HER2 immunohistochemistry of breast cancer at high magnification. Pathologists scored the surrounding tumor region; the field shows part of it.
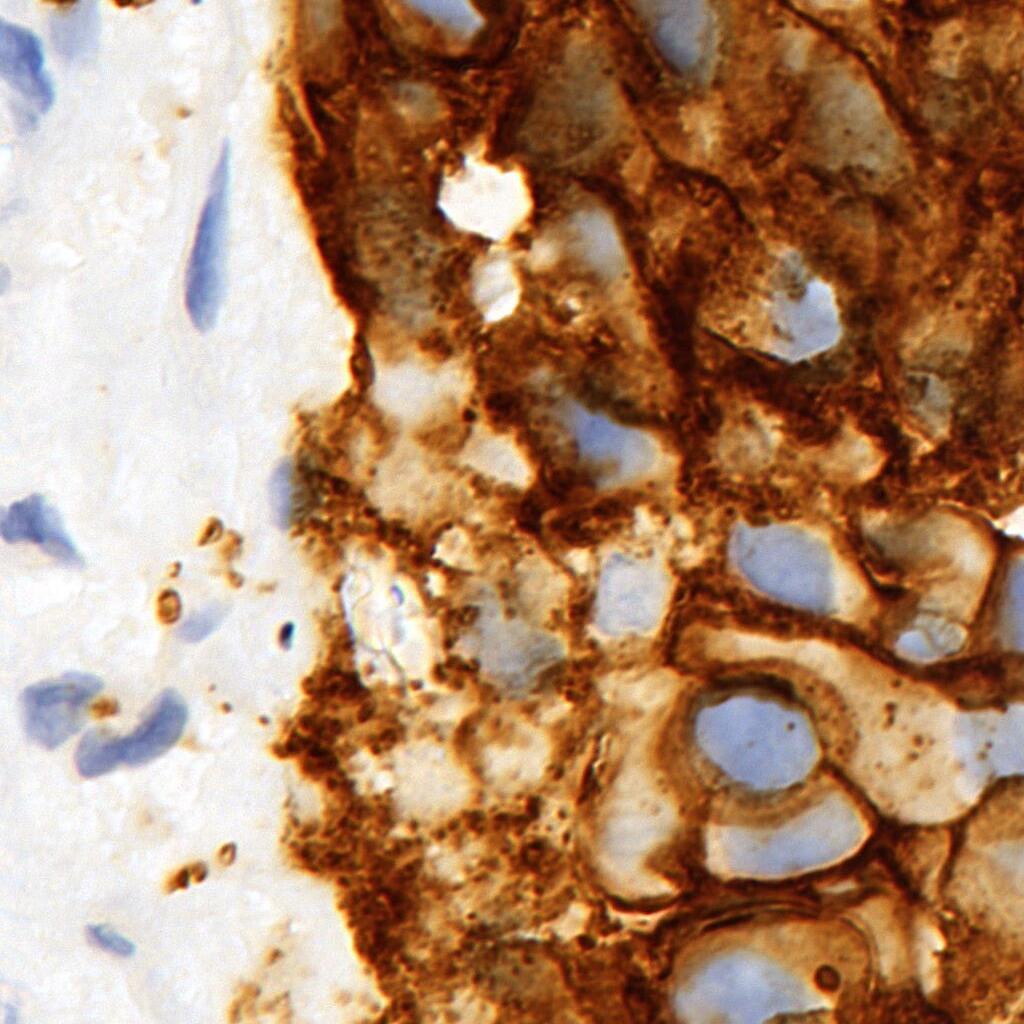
The region is positive for HER2 by immunohistochemistry (score 3+).